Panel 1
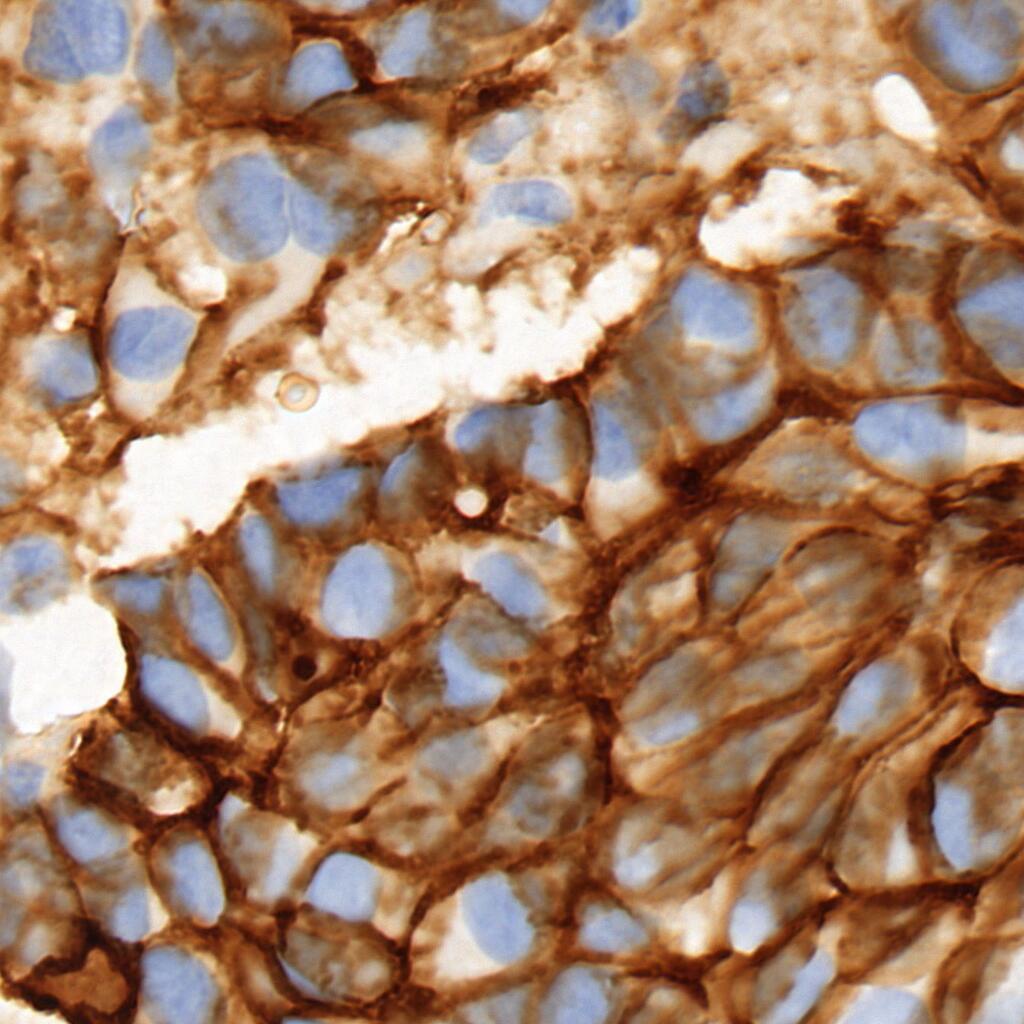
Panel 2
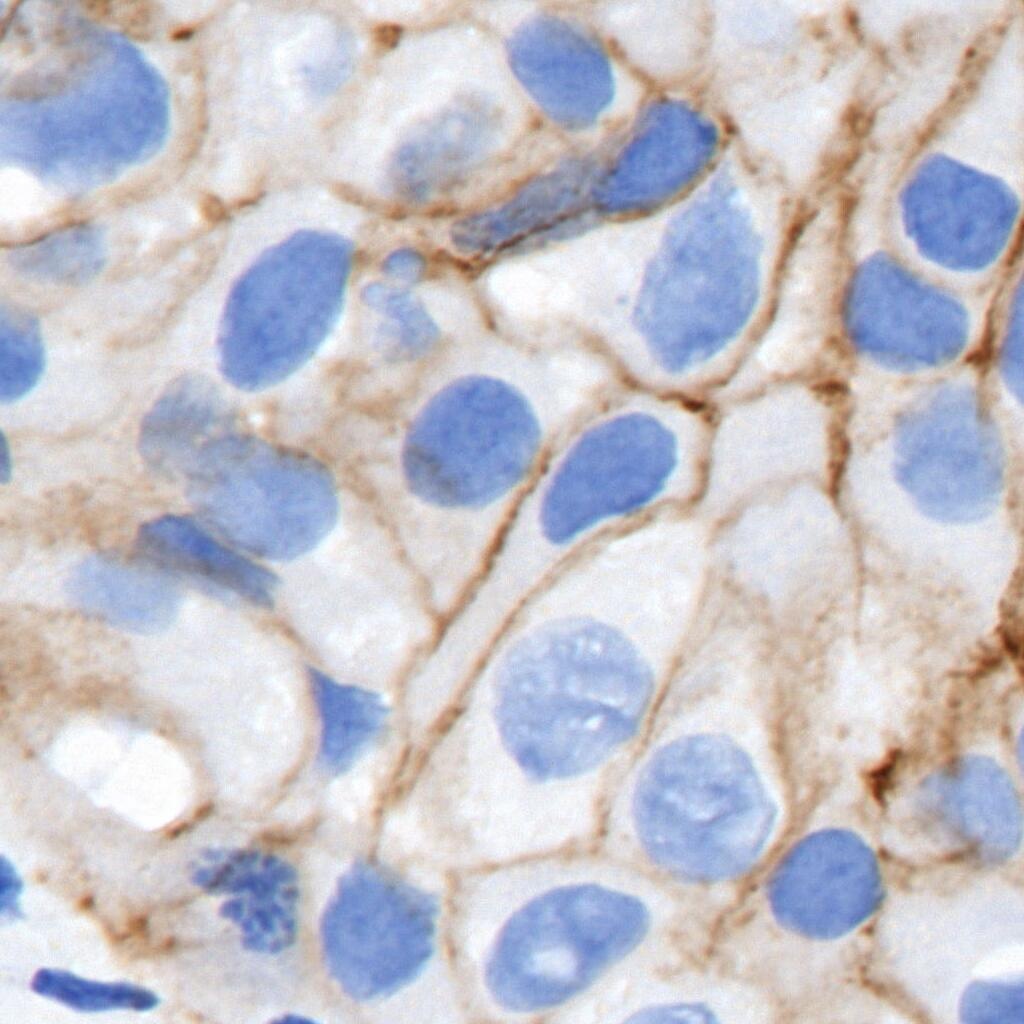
HER2 IHC of a breast tumor.
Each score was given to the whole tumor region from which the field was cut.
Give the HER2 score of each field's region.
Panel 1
Region's HER2 IHC score: 3+ (positive).
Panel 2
IHC score of the tumor region: 2+, equivocal. This score means weak to moderate circumferential membrane staining in over 10% of tumor cells.